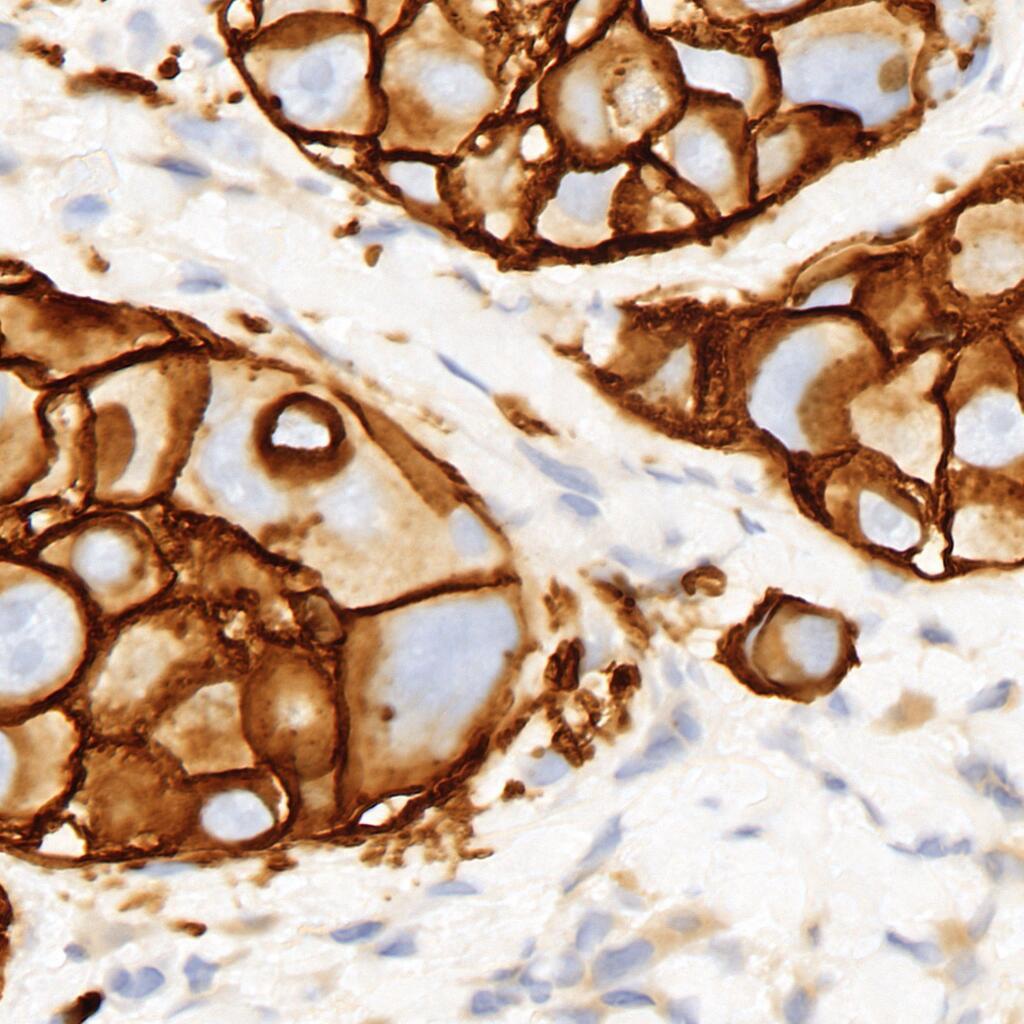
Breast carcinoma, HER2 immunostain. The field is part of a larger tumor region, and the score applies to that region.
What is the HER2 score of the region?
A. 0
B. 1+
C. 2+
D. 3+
D. 3+